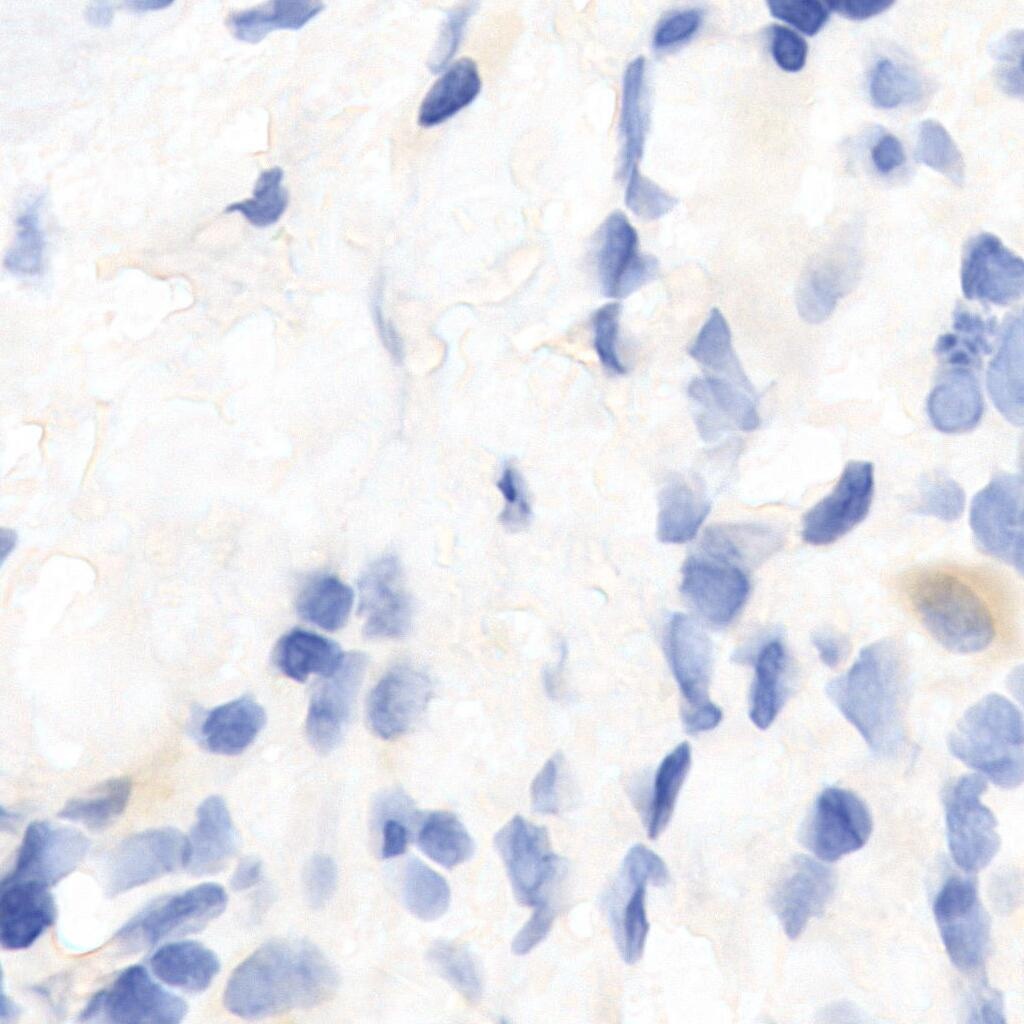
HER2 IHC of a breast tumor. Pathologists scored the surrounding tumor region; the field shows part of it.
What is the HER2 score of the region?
The region is negative for HER2 by immunohistochemistry (score 0).